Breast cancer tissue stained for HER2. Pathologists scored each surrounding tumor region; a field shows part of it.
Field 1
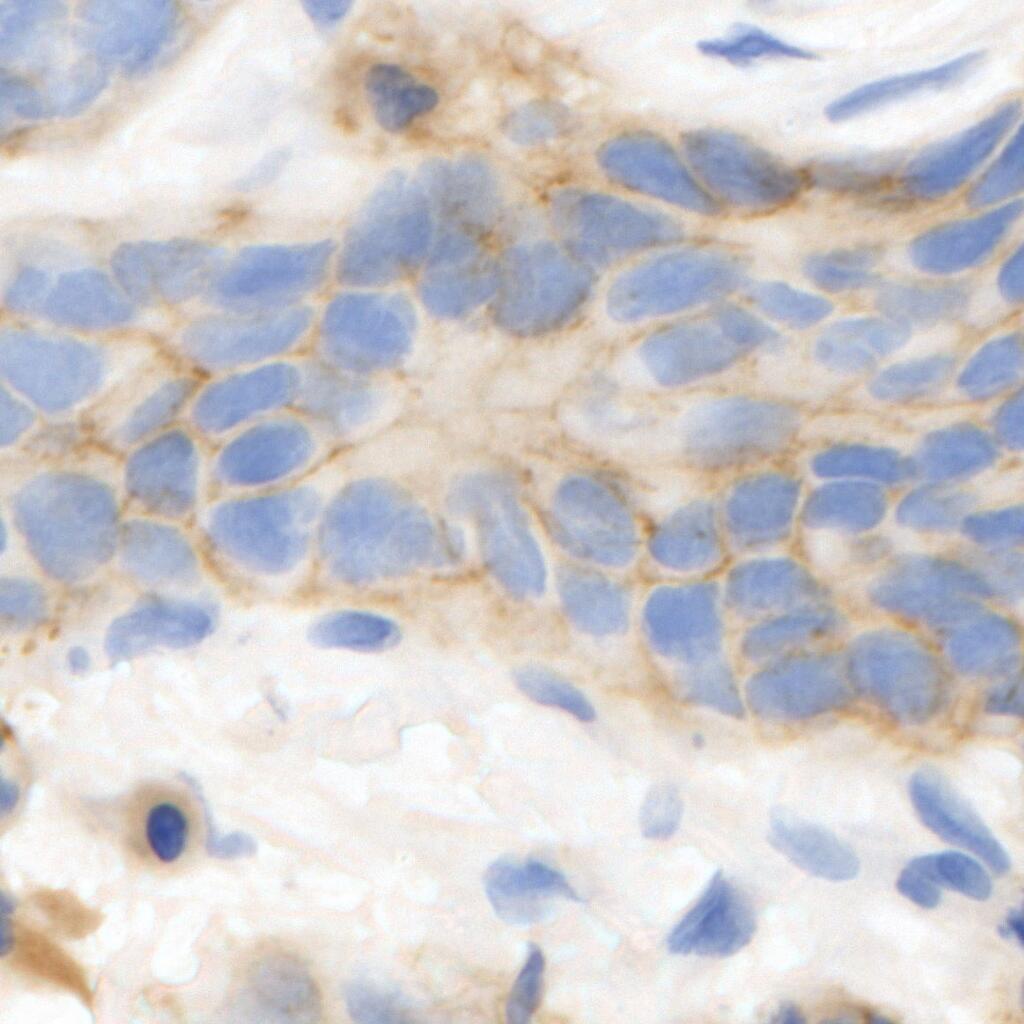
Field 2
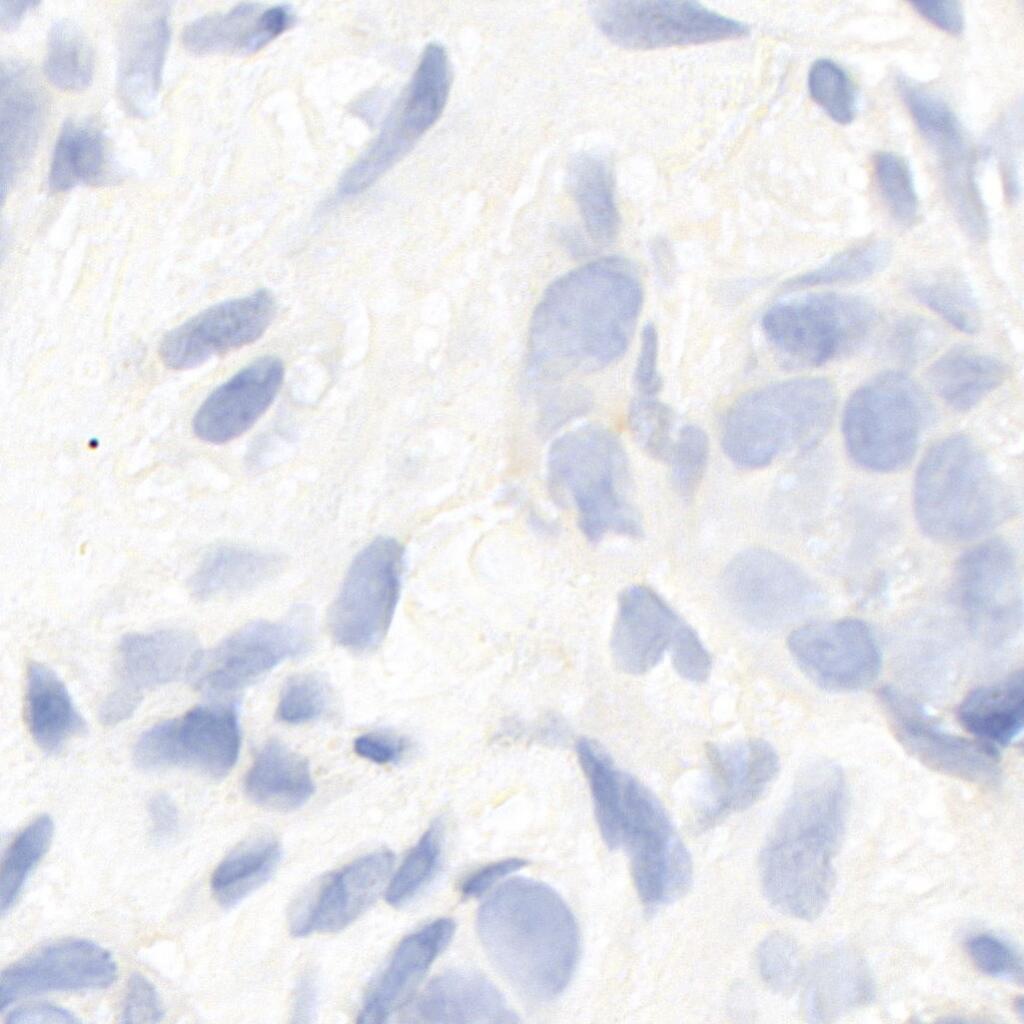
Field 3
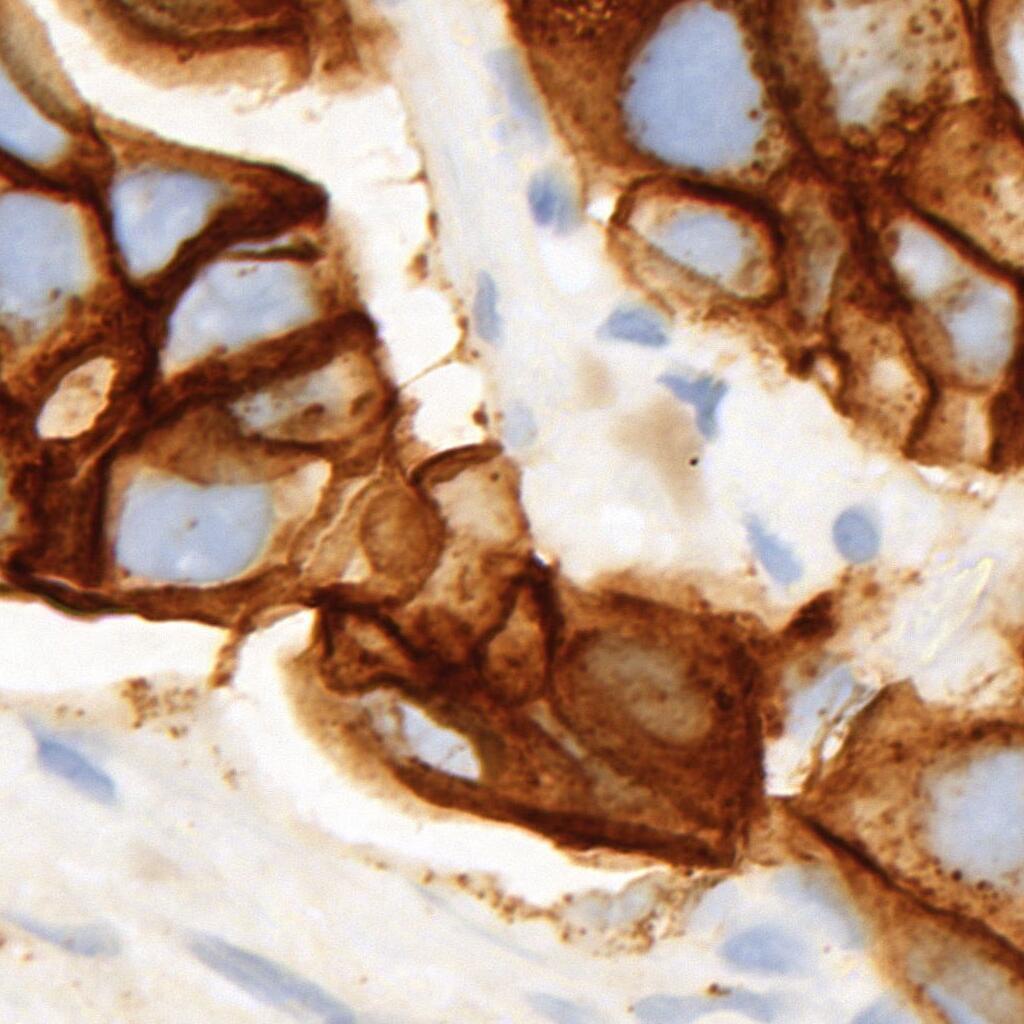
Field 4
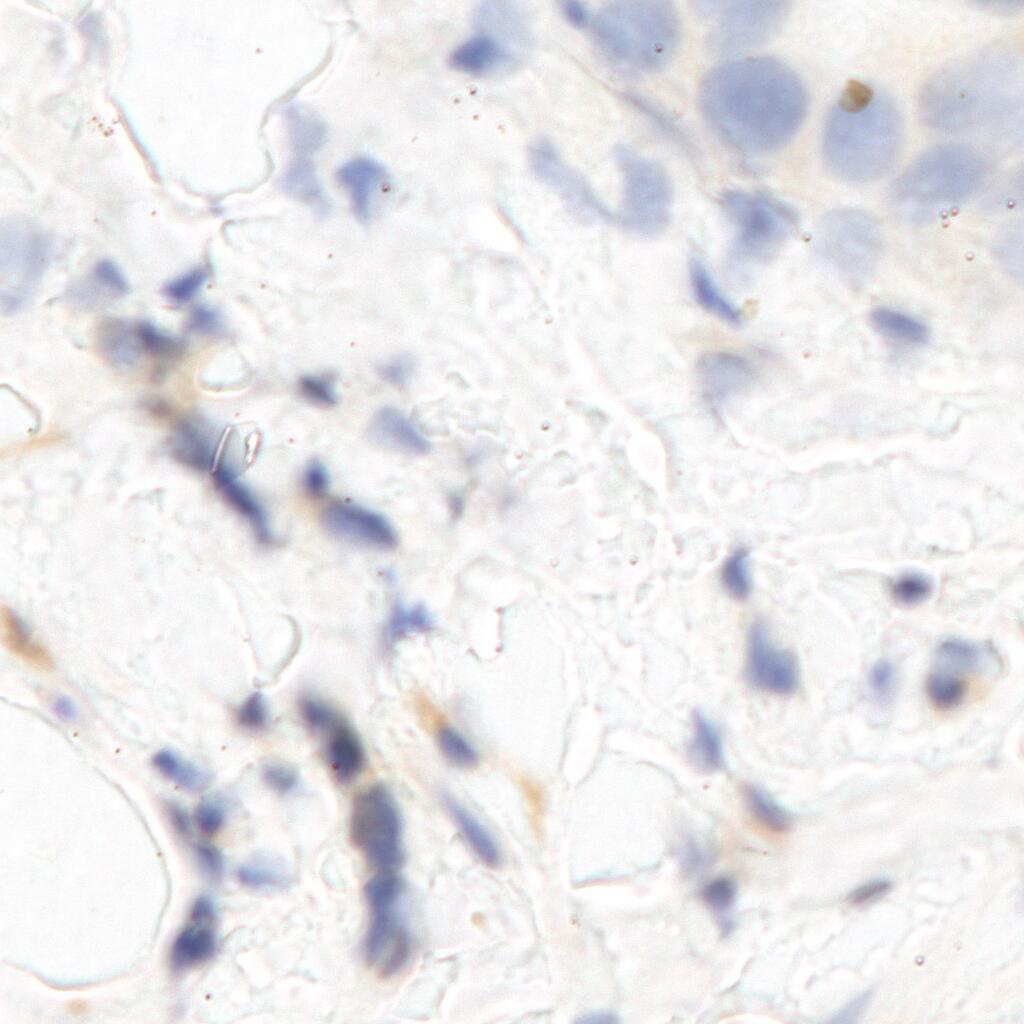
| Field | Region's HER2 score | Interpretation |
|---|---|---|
| 1 | 1+ | negative |
| 2 | 0 | negative |
| 3 | 3+ | positive |
| 4 | 0 | negative |